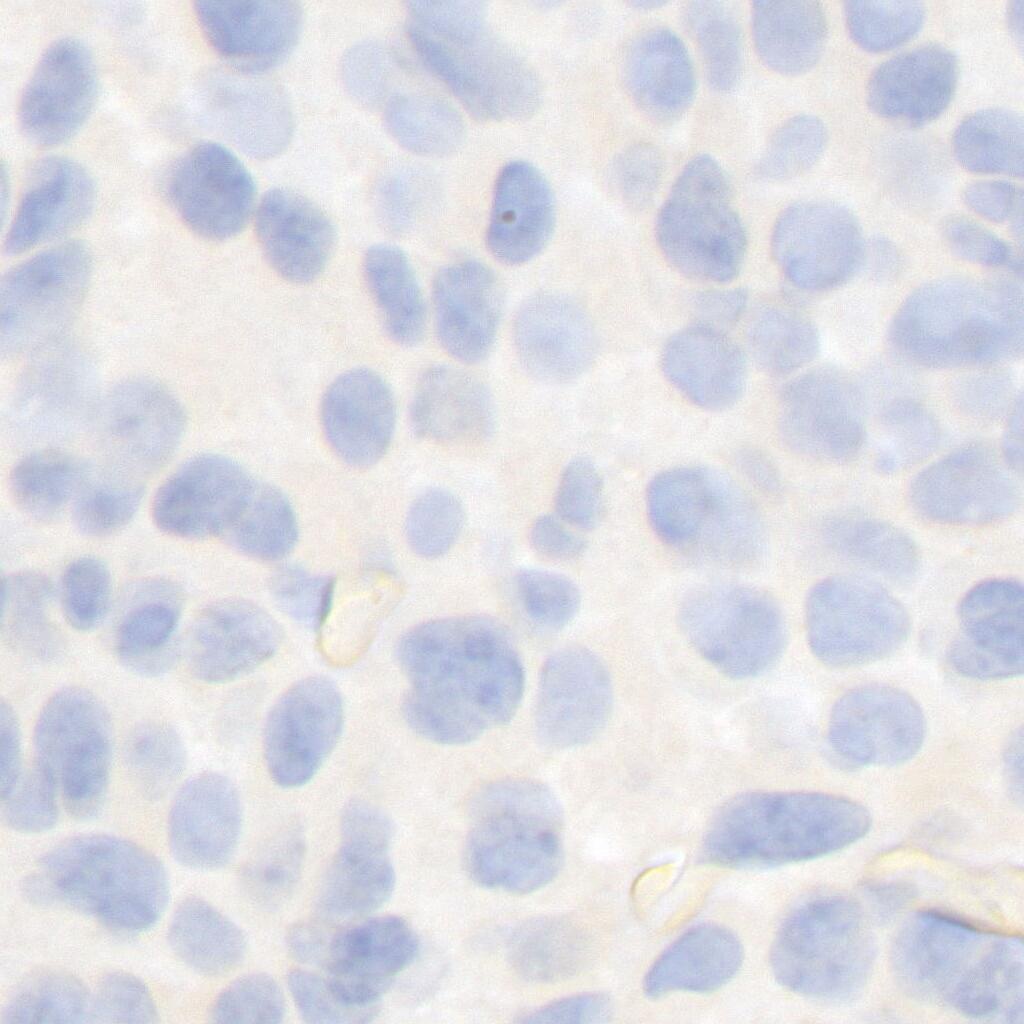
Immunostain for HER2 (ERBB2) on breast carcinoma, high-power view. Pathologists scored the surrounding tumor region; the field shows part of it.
{"region_her2_score": "0", "interpretation": "negative"}